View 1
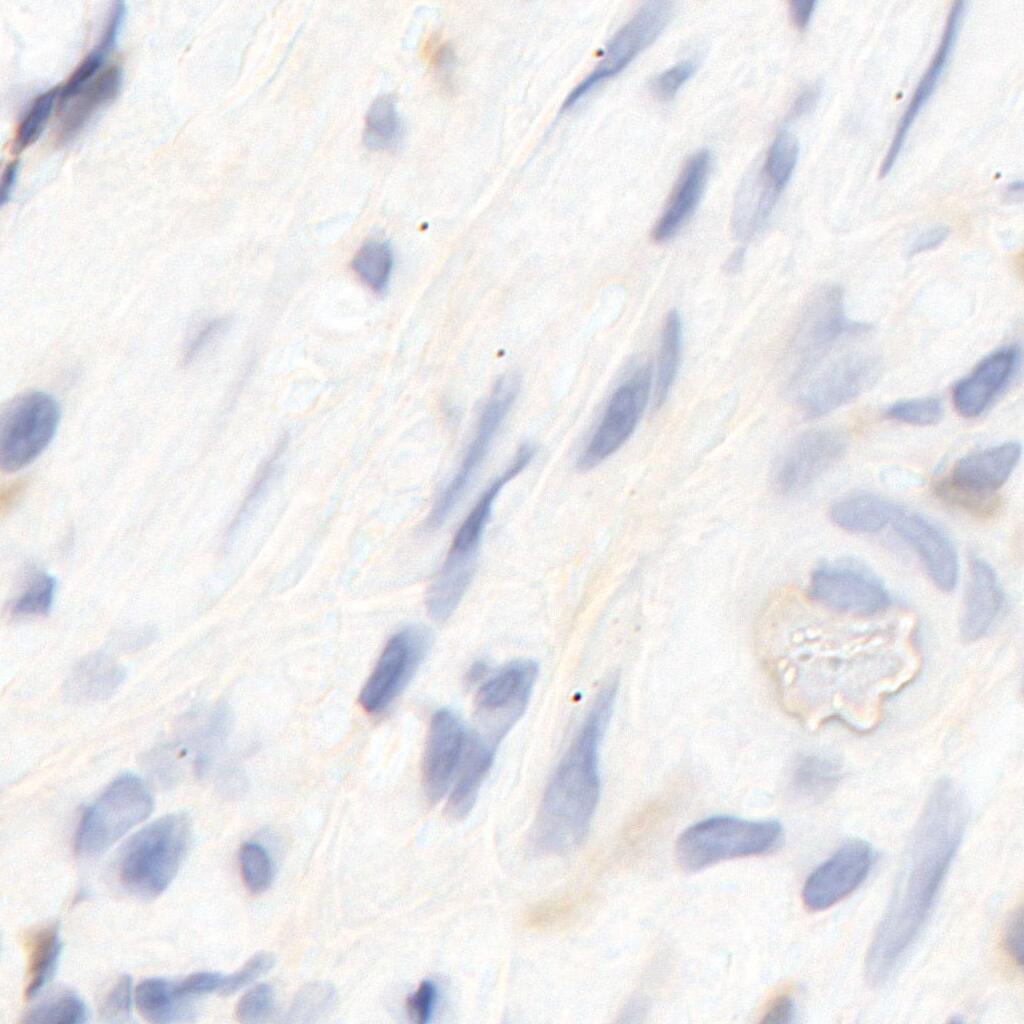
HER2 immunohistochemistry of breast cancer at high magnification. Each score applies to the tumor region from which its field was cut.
HER2 score of the region: 0, negative.
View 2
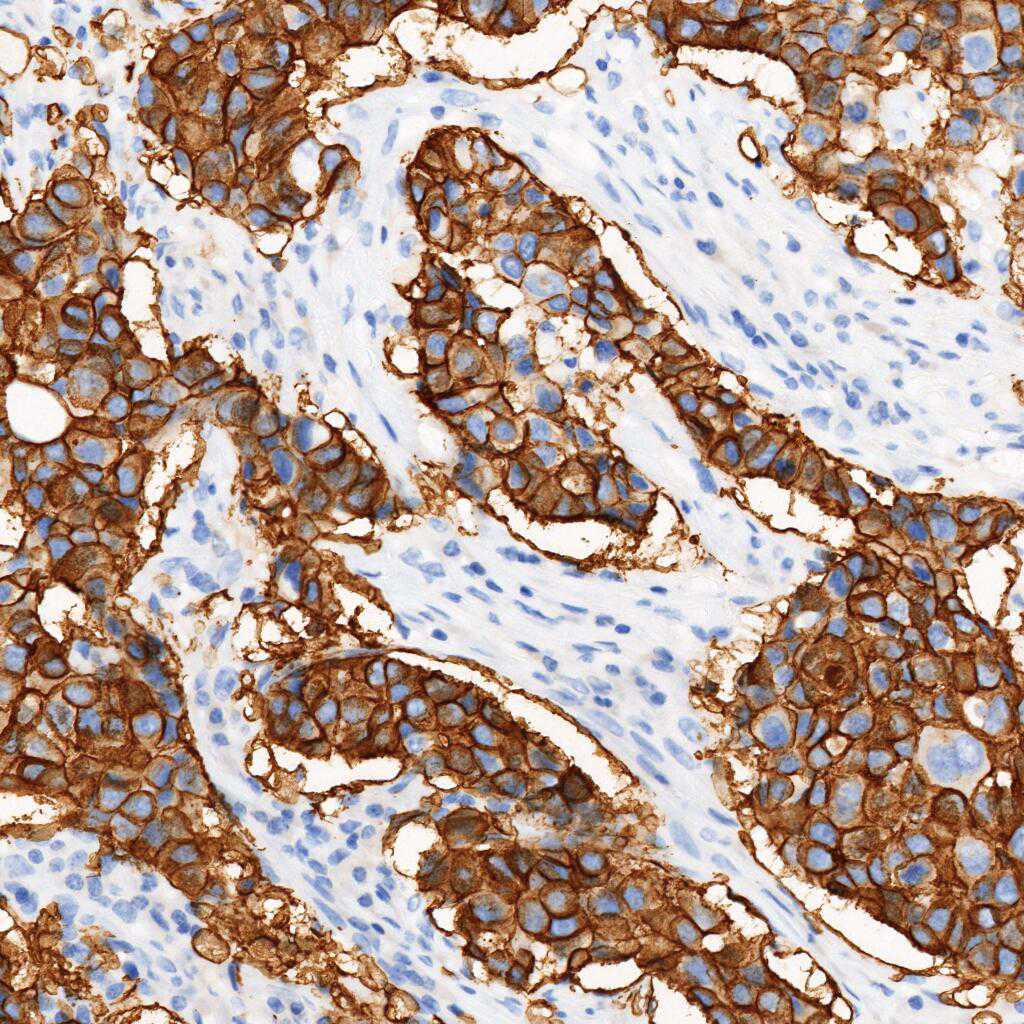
HER2 score of the region: 3+, positive. This score means intense, complete circumferential membrane staining in over 10% of tumor cells.